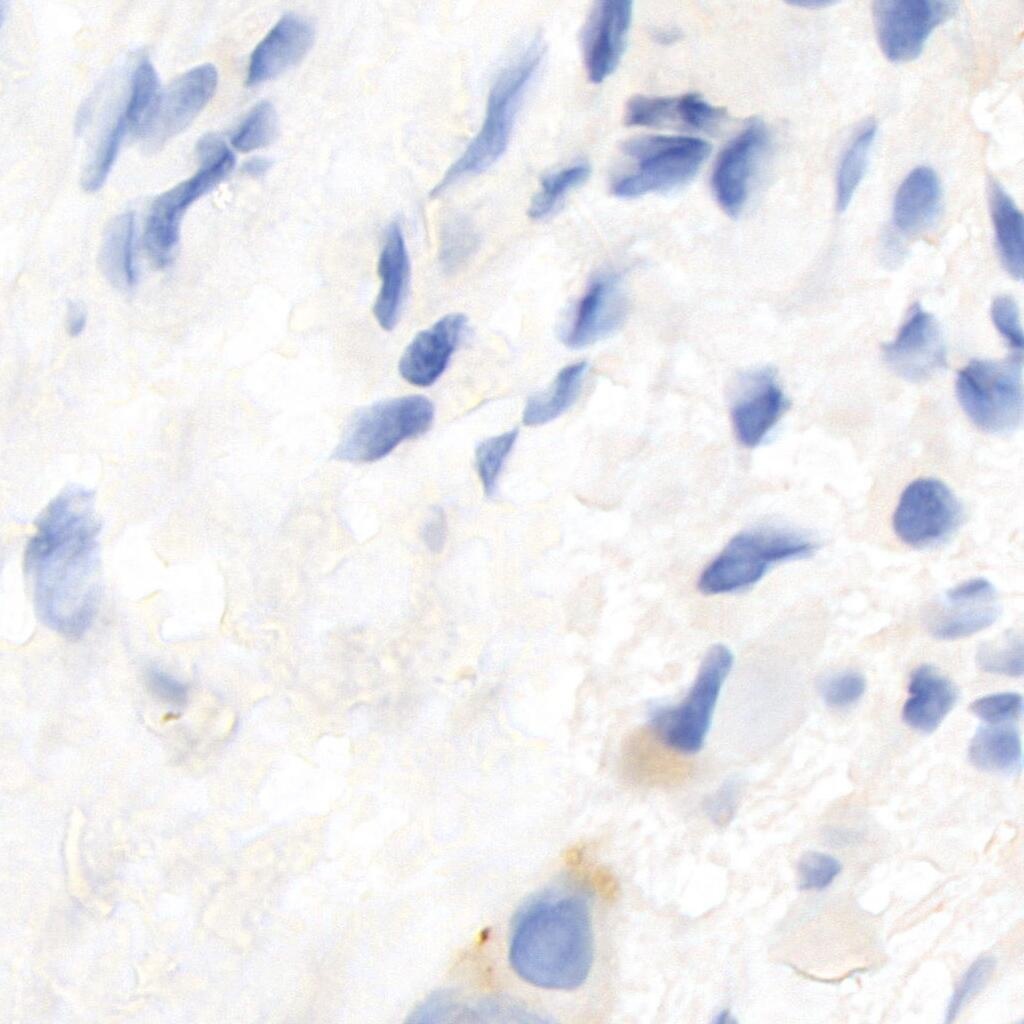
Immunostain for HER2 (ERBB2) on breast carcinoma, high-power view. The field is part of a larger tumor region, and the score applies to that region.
IHC score of the tumor region: 0 (negative).